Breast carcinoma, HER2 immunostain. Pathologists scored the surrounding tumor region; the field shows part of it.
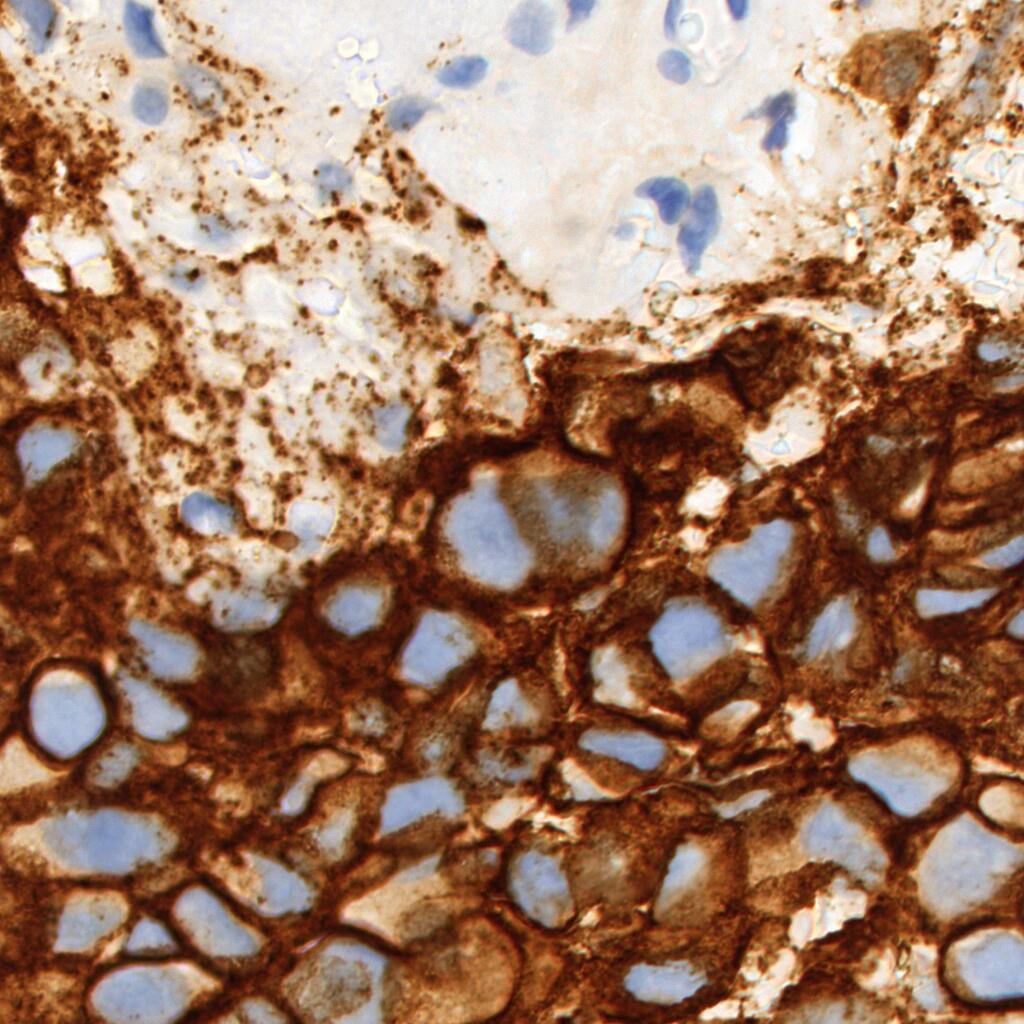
{"region_her2_ihc_score": "3+", "interpretation": "positive"}